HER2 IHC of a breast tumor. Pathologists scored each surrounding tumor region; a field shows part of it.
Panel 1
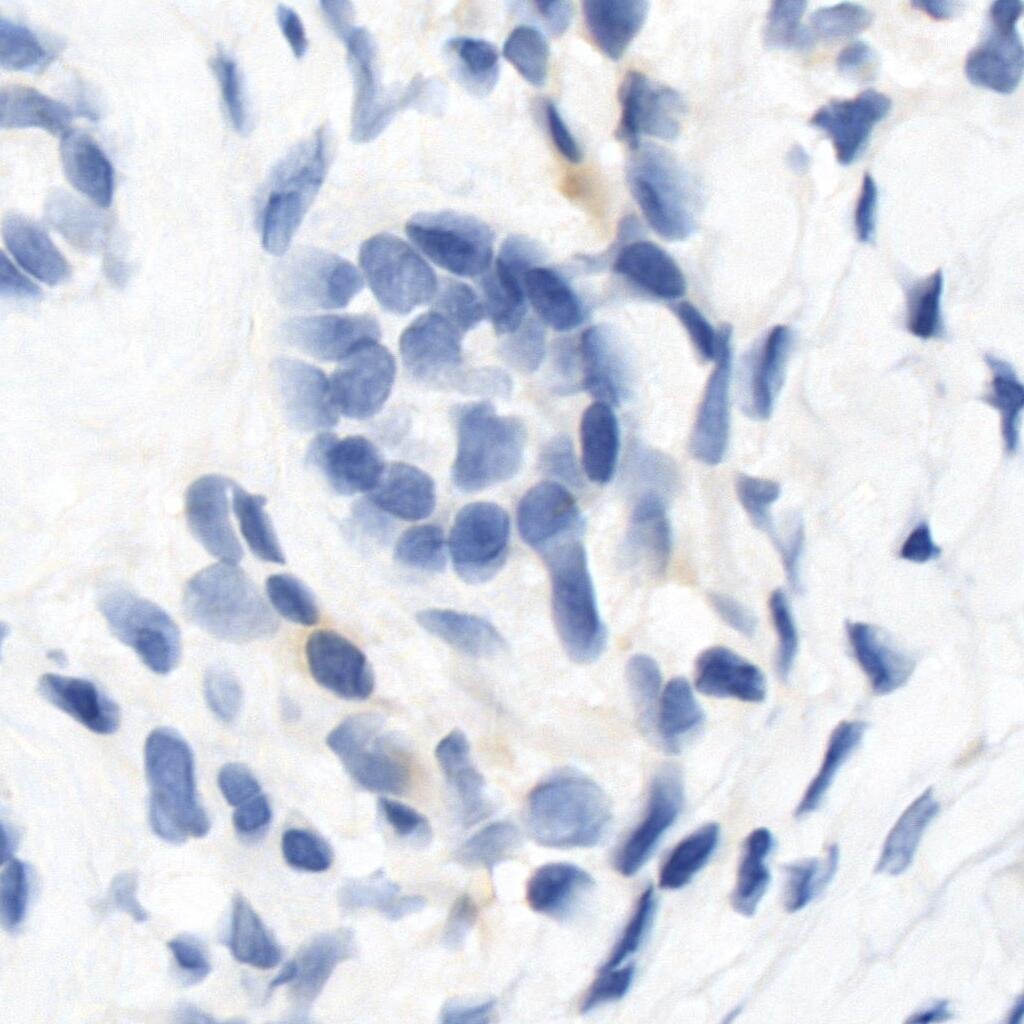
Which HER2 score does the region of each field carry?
IHC score of the tumor region: 0, negative.
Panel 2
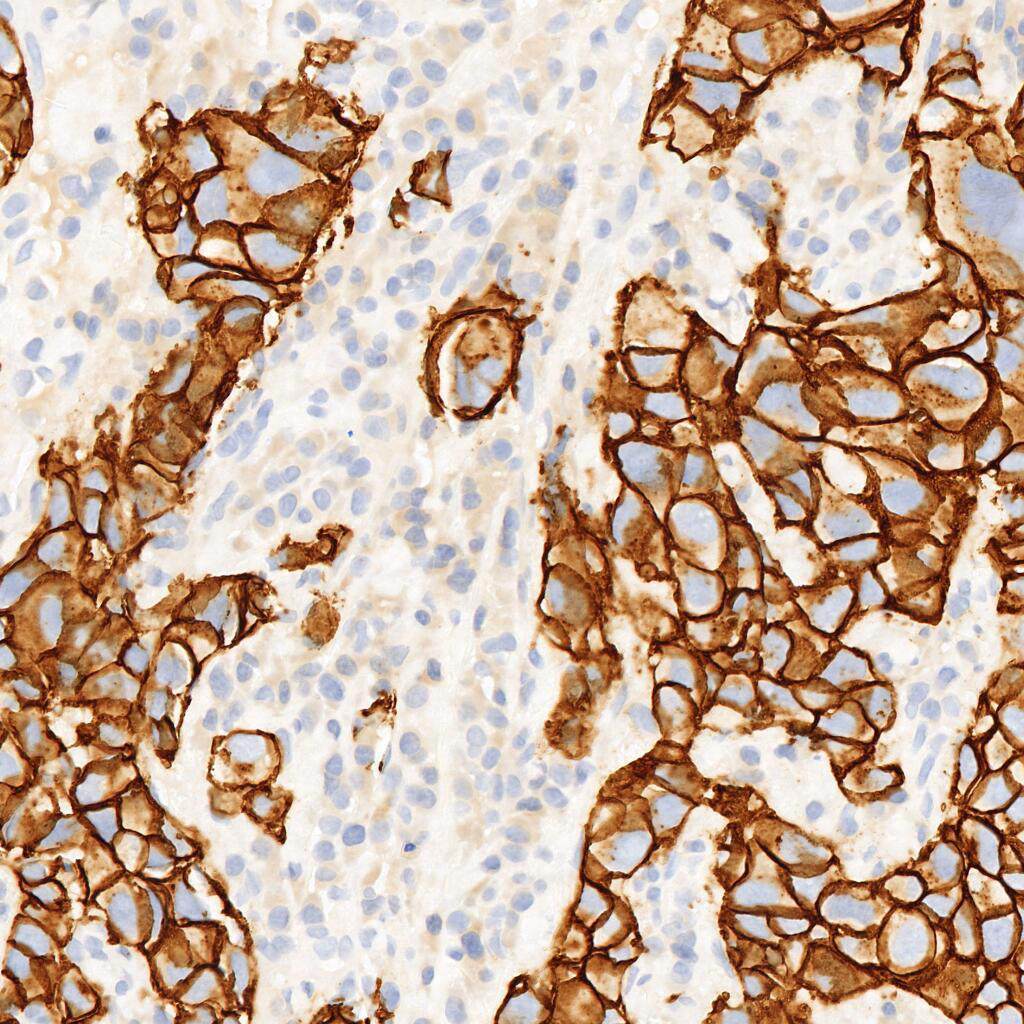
Region's HER2 IHC score: 3+ (positive).